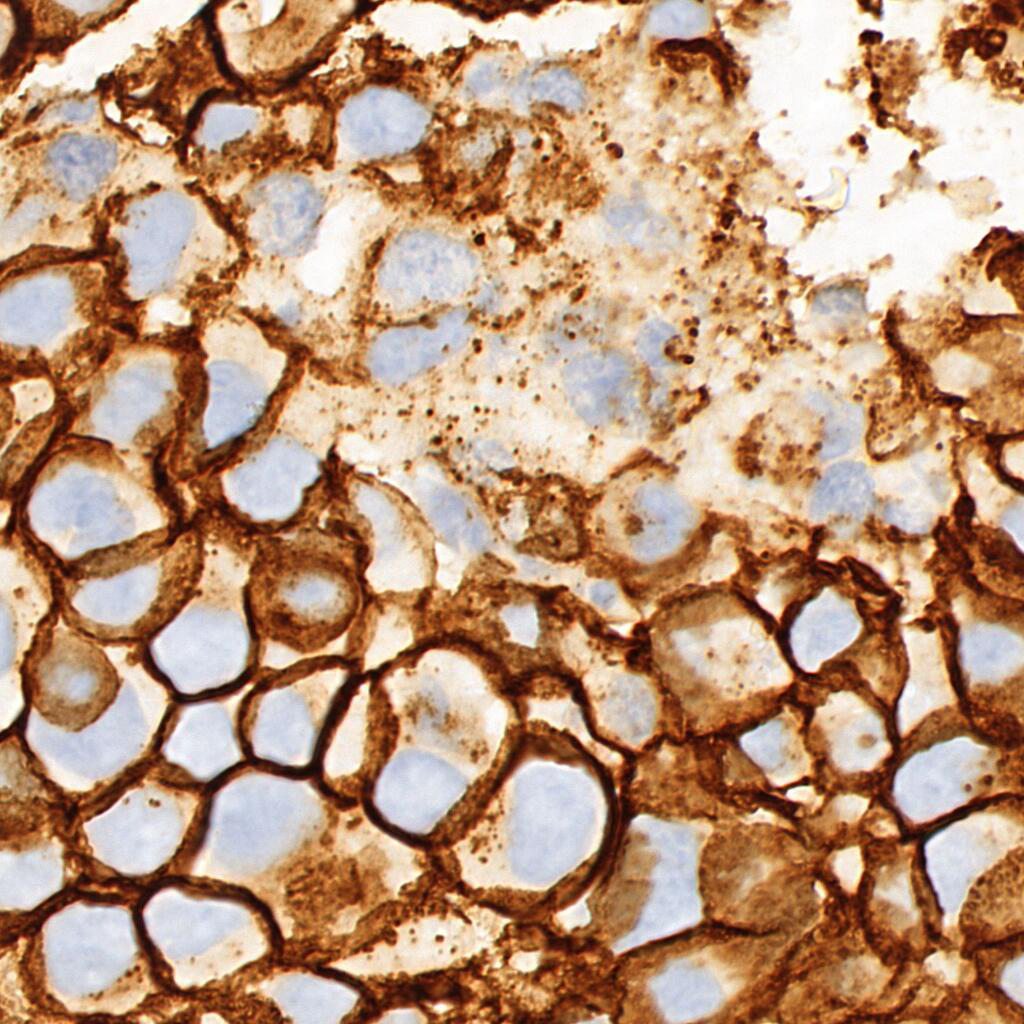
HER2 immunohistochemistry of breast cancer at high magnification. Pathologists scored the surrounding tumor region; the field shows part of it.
IHC score of the tumor region: 3+, positive. This score means intense, complete circumferential membrane staining in over 10% of tumor cells.